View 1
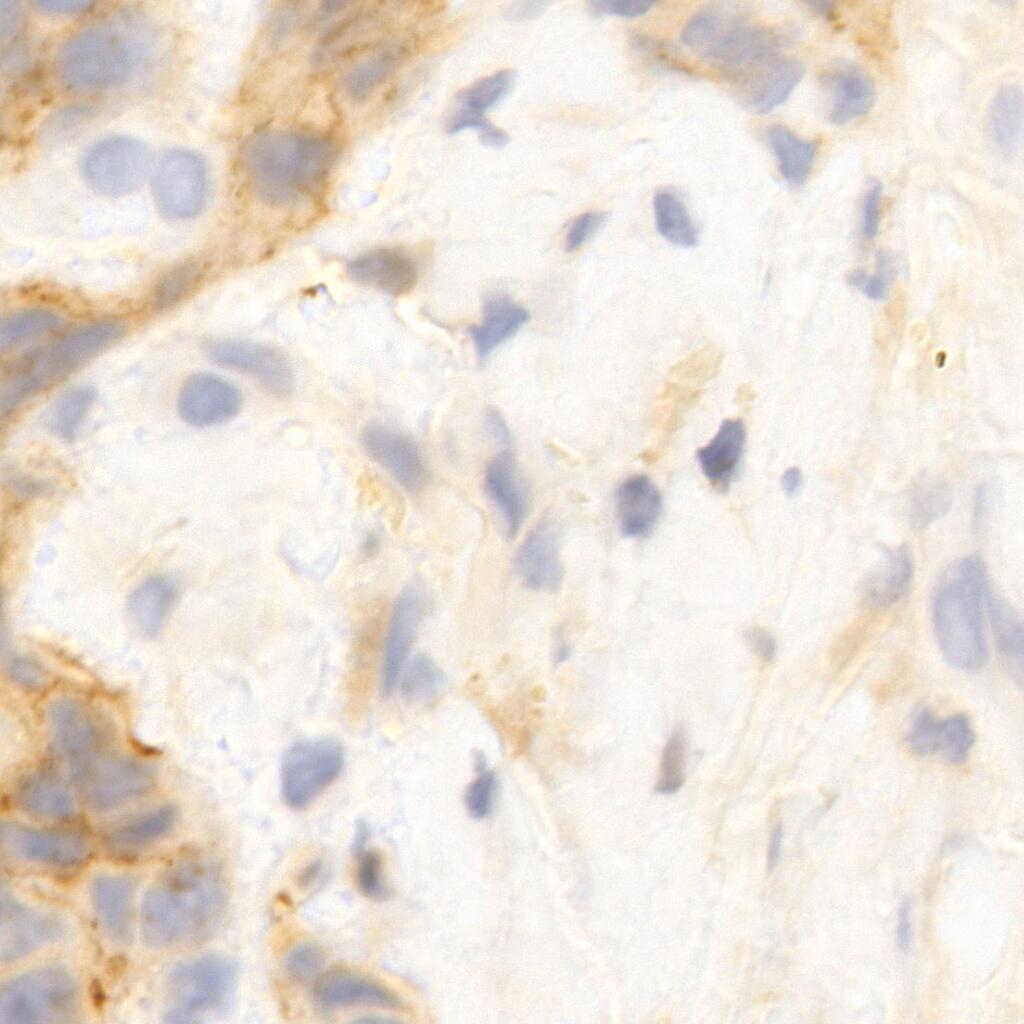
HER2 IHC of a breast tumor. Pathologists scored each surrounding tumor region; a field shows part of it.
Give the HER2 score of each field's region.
HER2 score of the region: 1+ (negative).
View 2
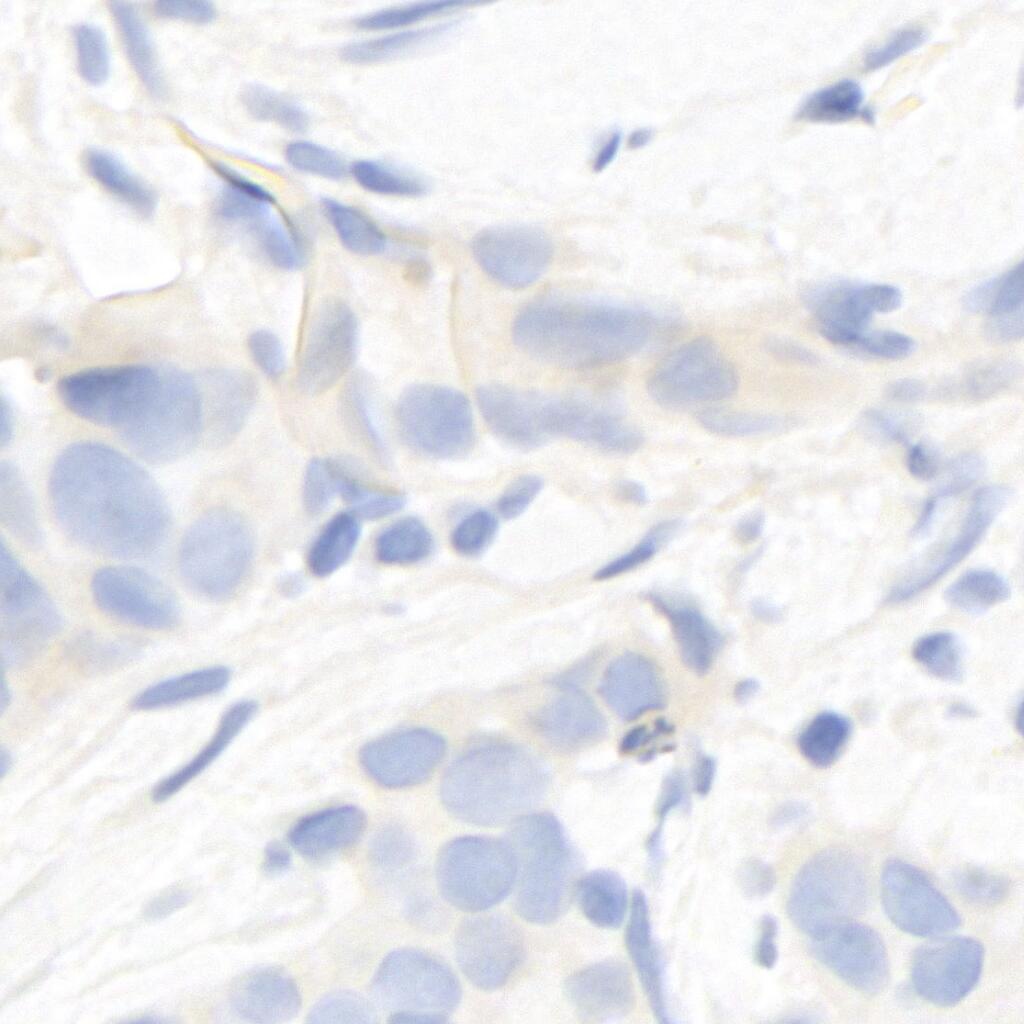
IHC score of the tumor region: 0 (negative).
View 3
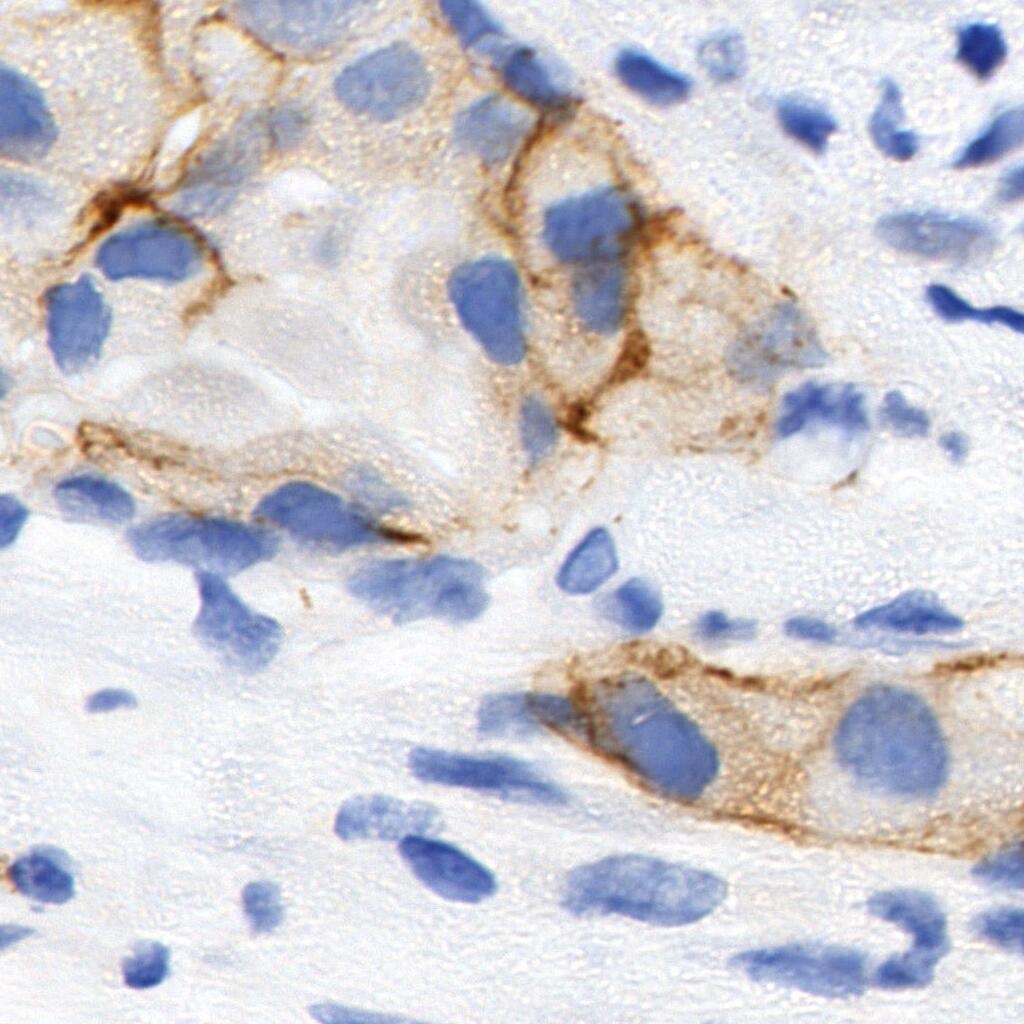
Region's HER2 IHC score: 2+ (equivocal).
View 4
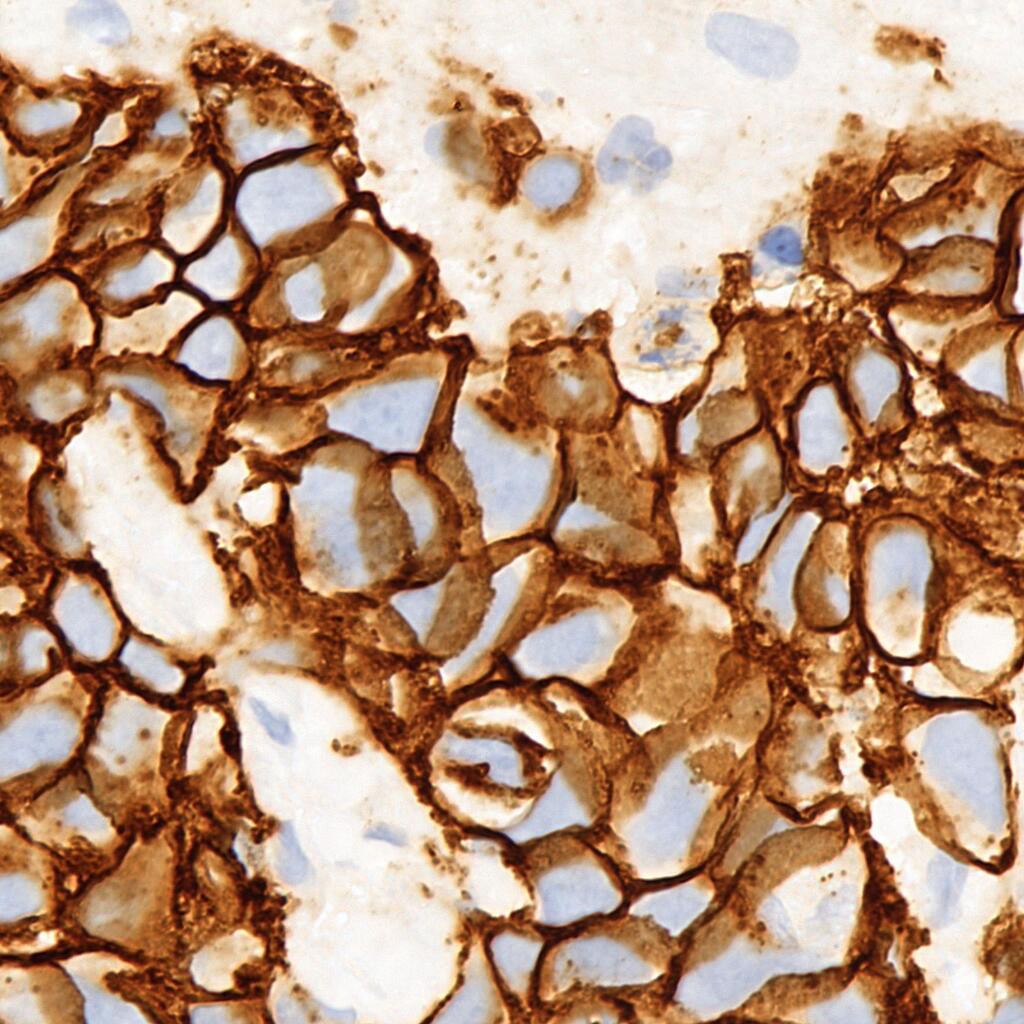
HER2 score of the region: 3+, positive.